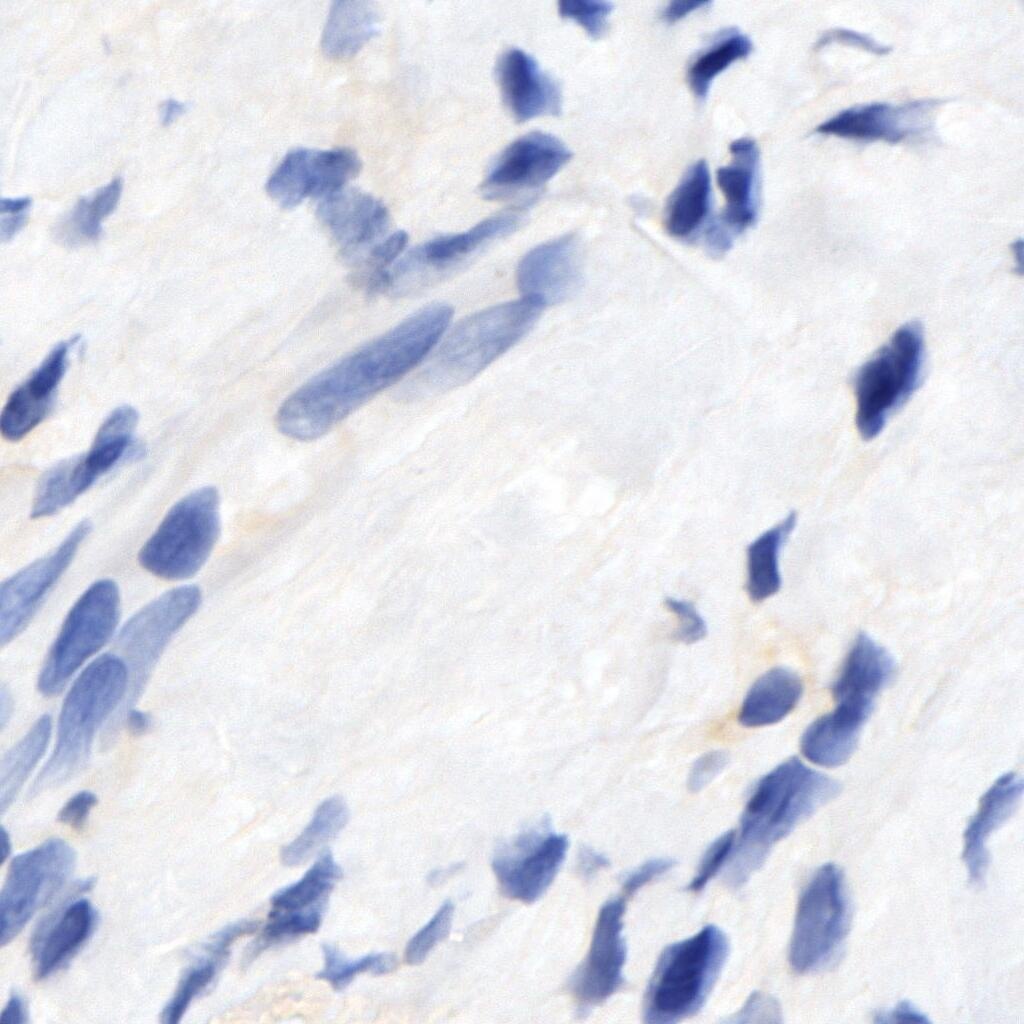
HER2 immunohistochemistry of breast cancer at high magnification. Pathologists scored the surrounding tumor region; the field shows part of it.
HER2 score of the region: 0 (negative).